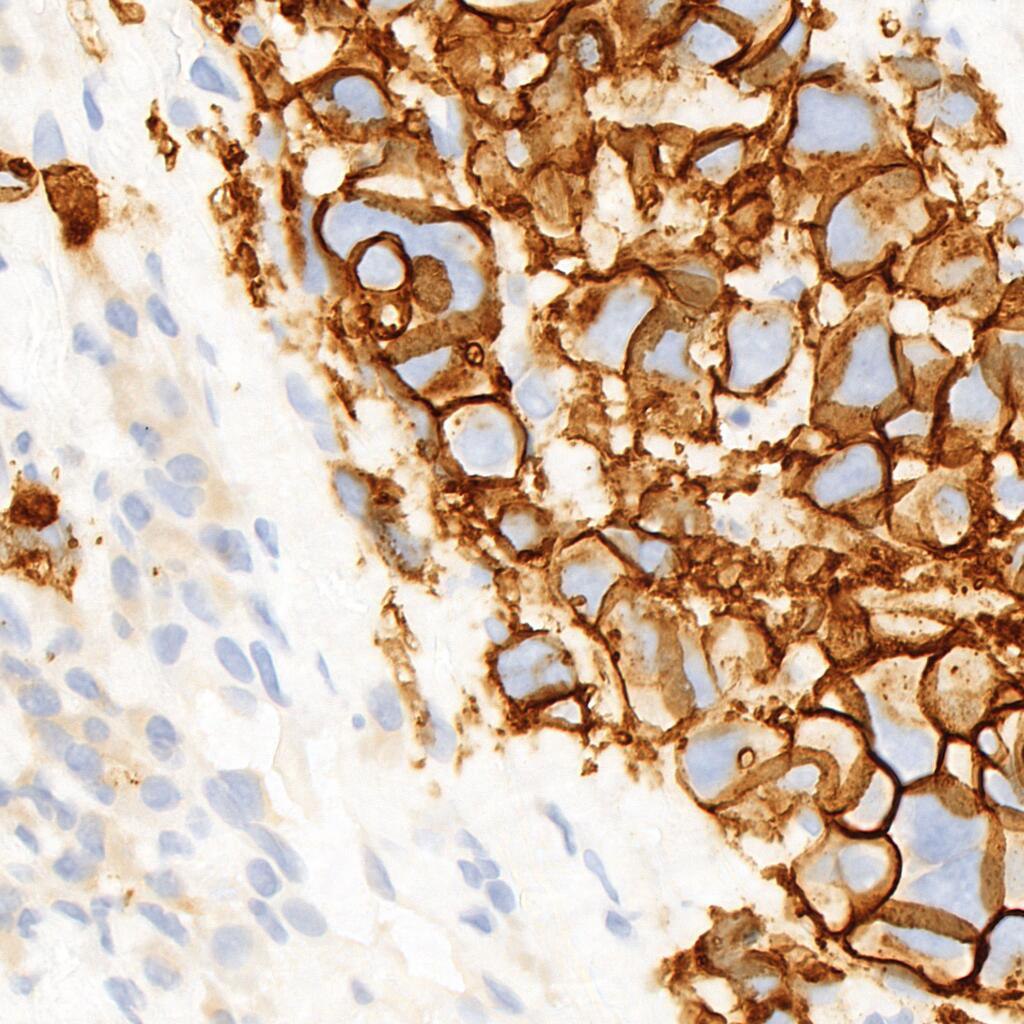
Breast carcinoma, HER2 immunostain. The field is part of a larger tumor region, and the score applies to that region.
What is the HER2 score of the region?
The region is positive for HER2 by immunohistochemistry (score 3+).